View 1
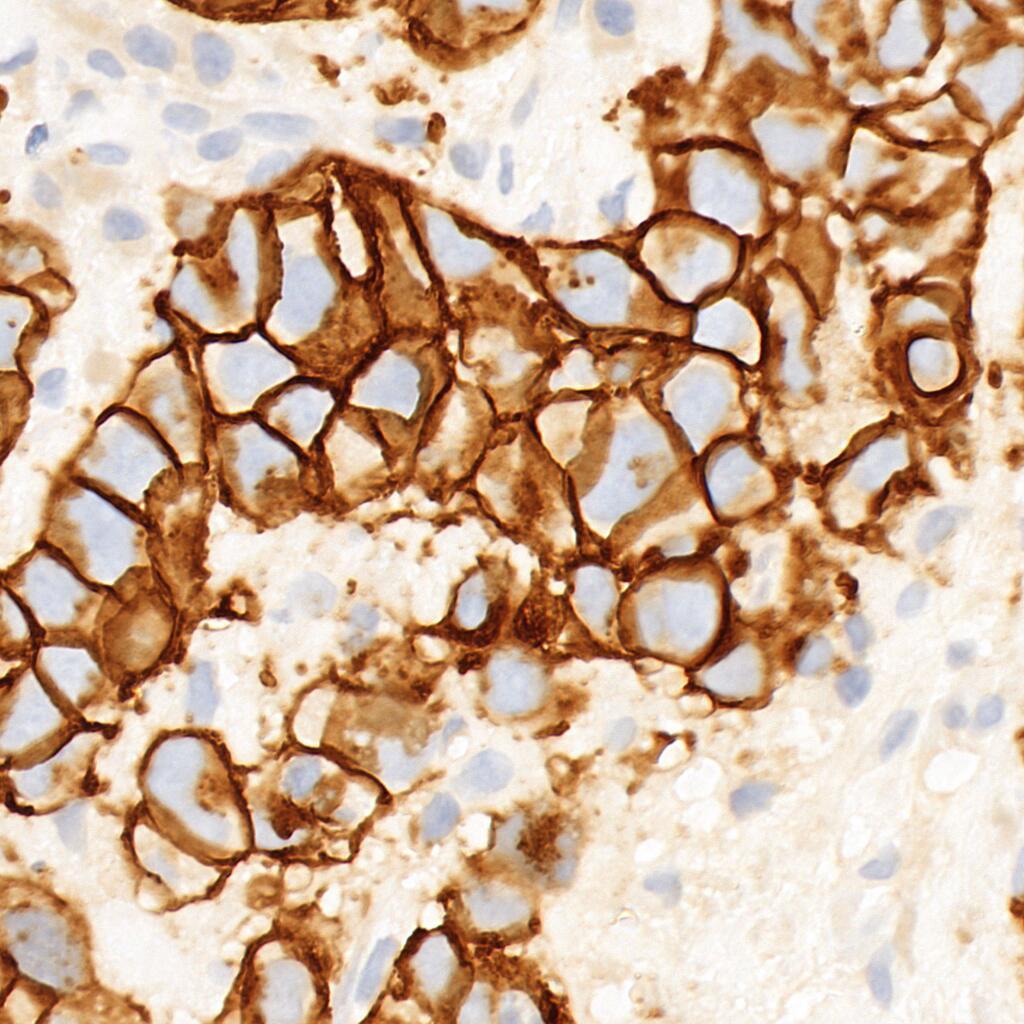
Breast cancer tissue stained for HER2.
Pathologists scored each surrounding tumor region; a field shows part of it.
The region scores 3+, a score defined as intense, complete circumferential membrane staining in over 10% of tumor cells. The result is positive. A patient's HER2 score is read over the whole tumor, not one field.
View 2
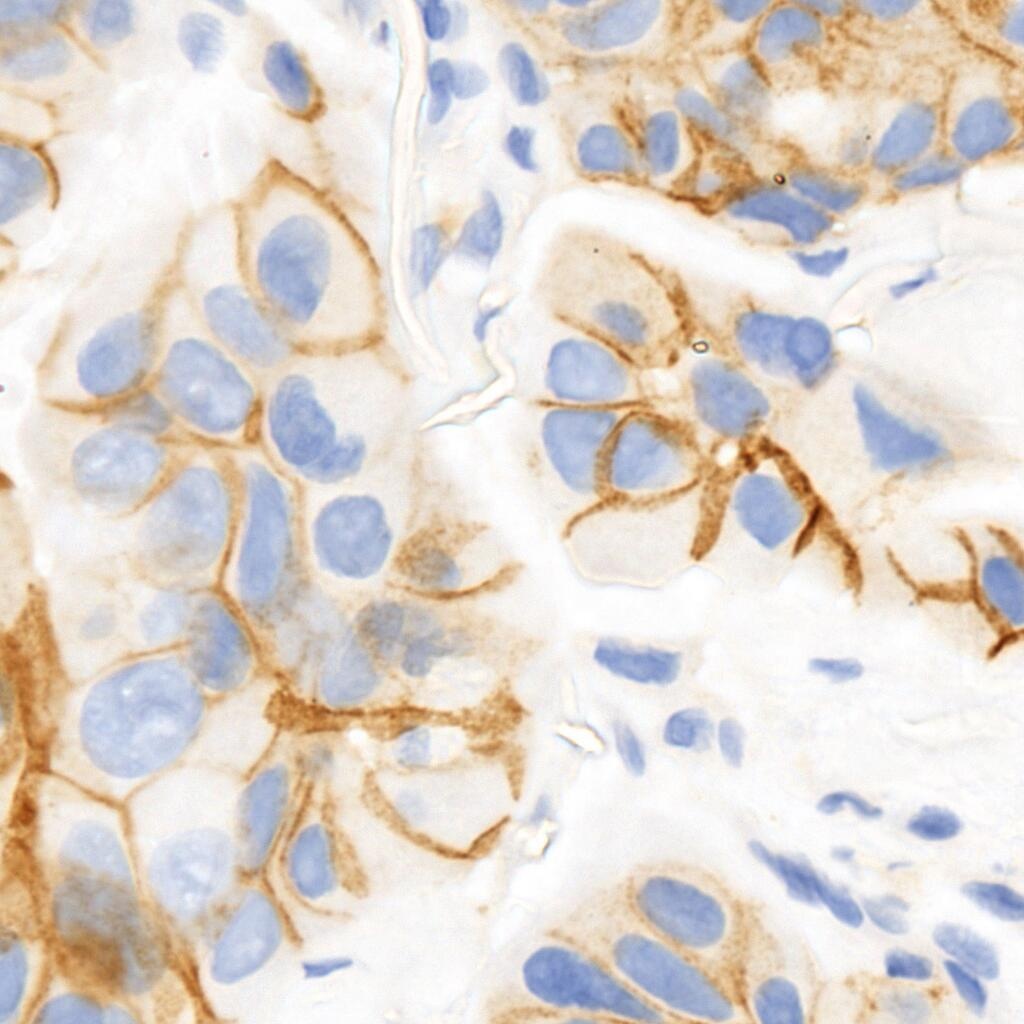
The region scores 2+, which is equivocal.